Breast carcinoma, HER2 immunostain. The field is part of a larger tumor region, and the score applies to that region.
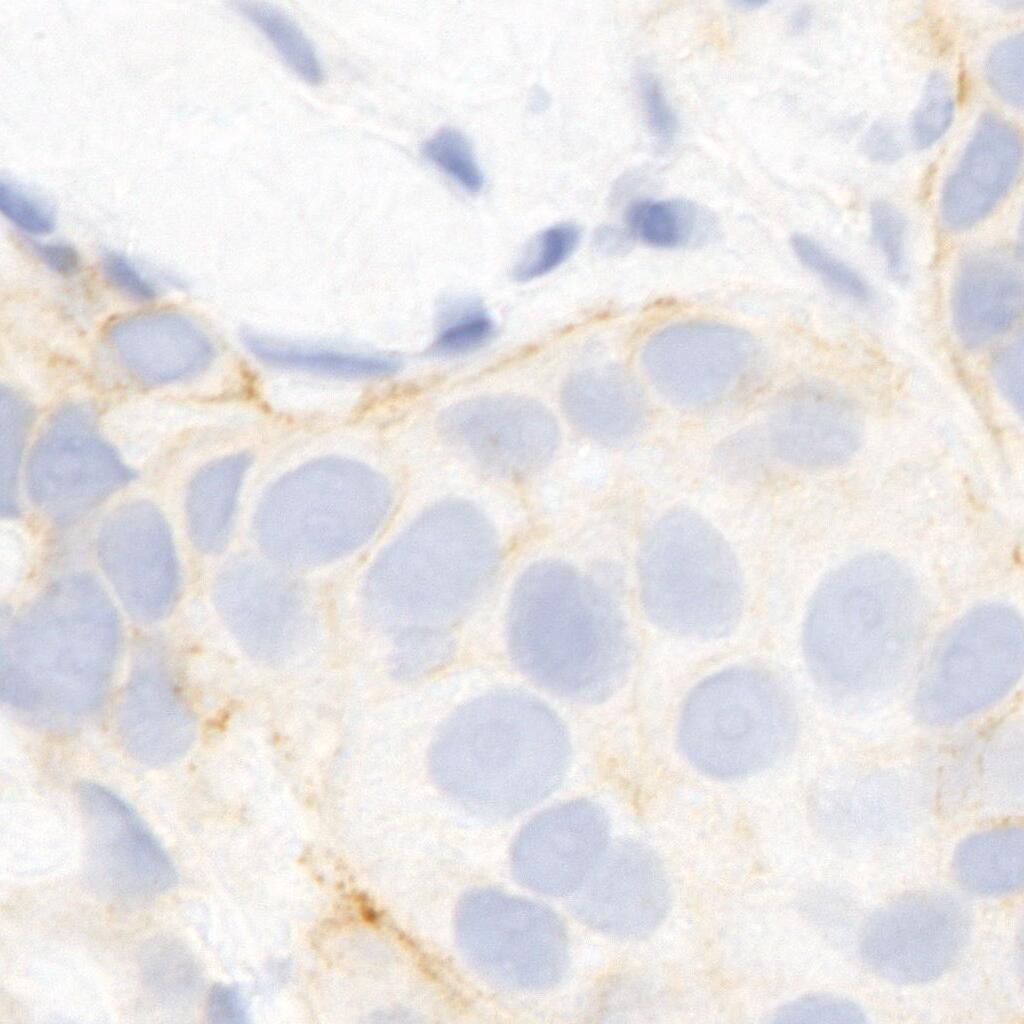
Region's HER2 IHC score: 1+, negative.